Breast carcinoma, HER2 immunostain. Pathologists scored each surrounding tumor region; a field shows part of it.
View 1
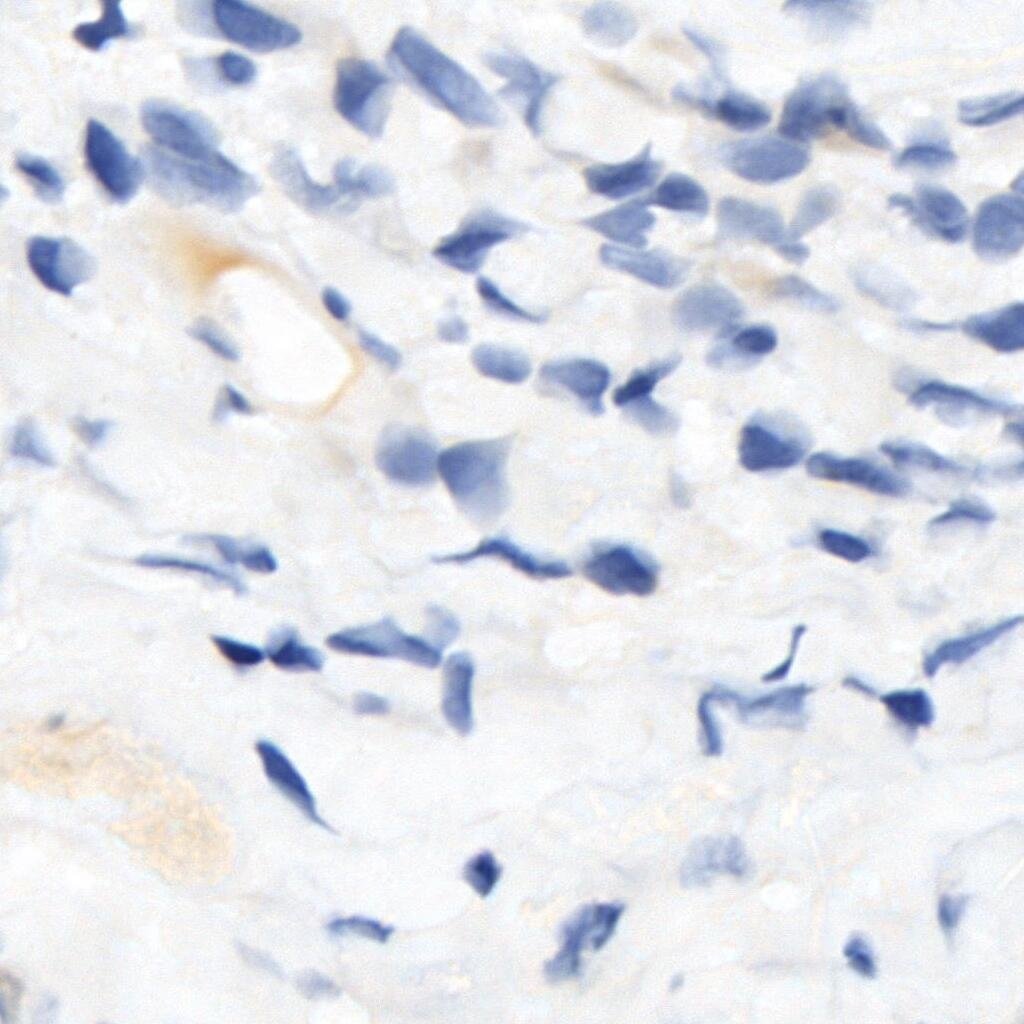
{"region_her2_ihc_score": "0", "interpretation": "negative"}
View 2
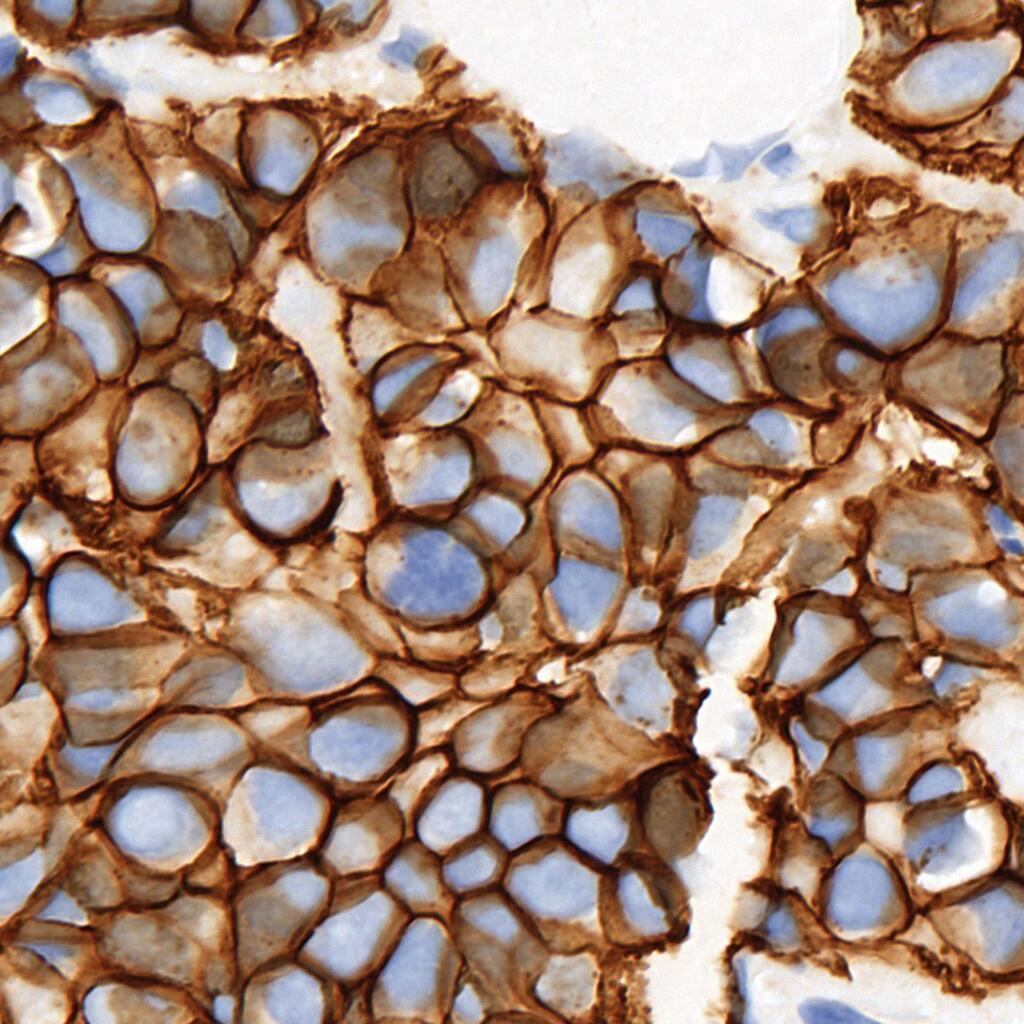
{"region_her2_score": "3+", "interpretation": "positive"}